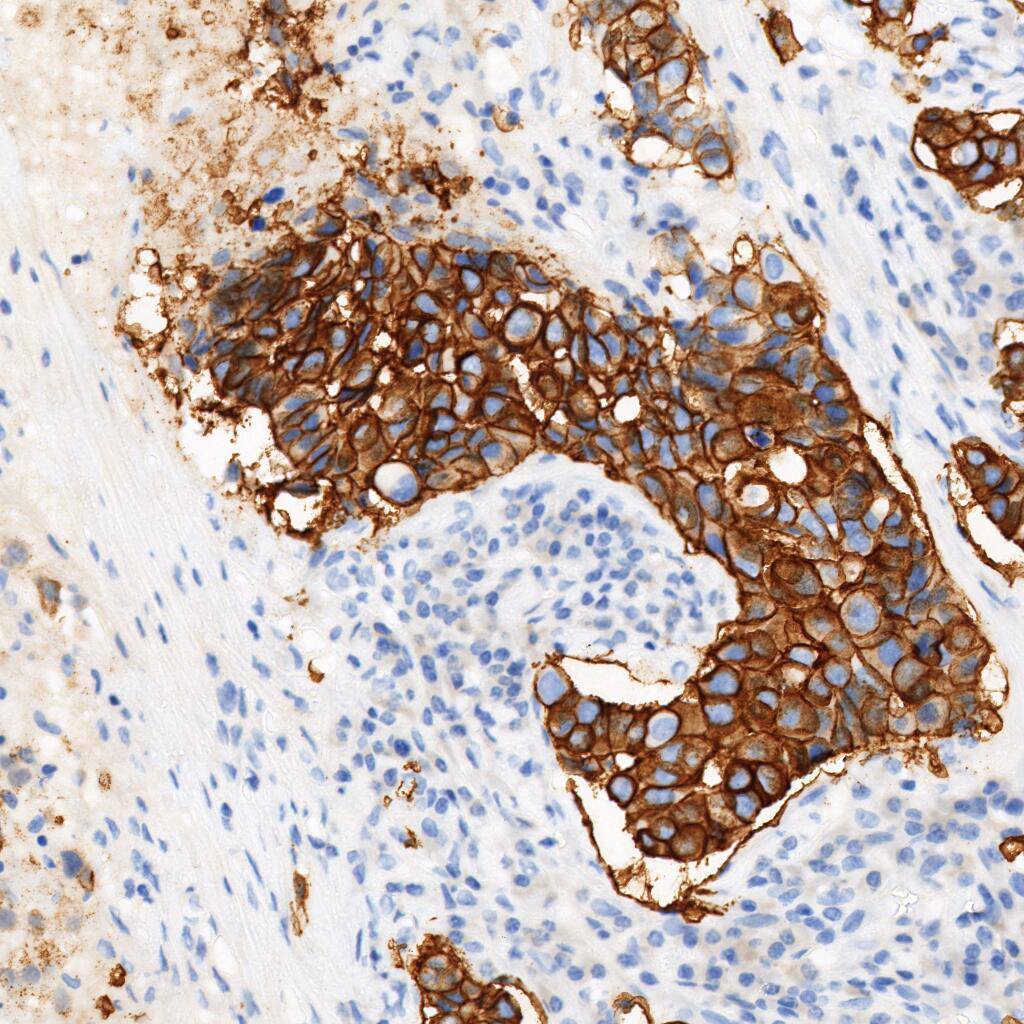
Breast carcinoma, HER2 immunostain.
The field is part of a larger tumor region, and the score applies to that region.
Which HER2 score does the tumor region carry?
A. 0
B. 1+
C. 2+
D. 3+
D. 3+